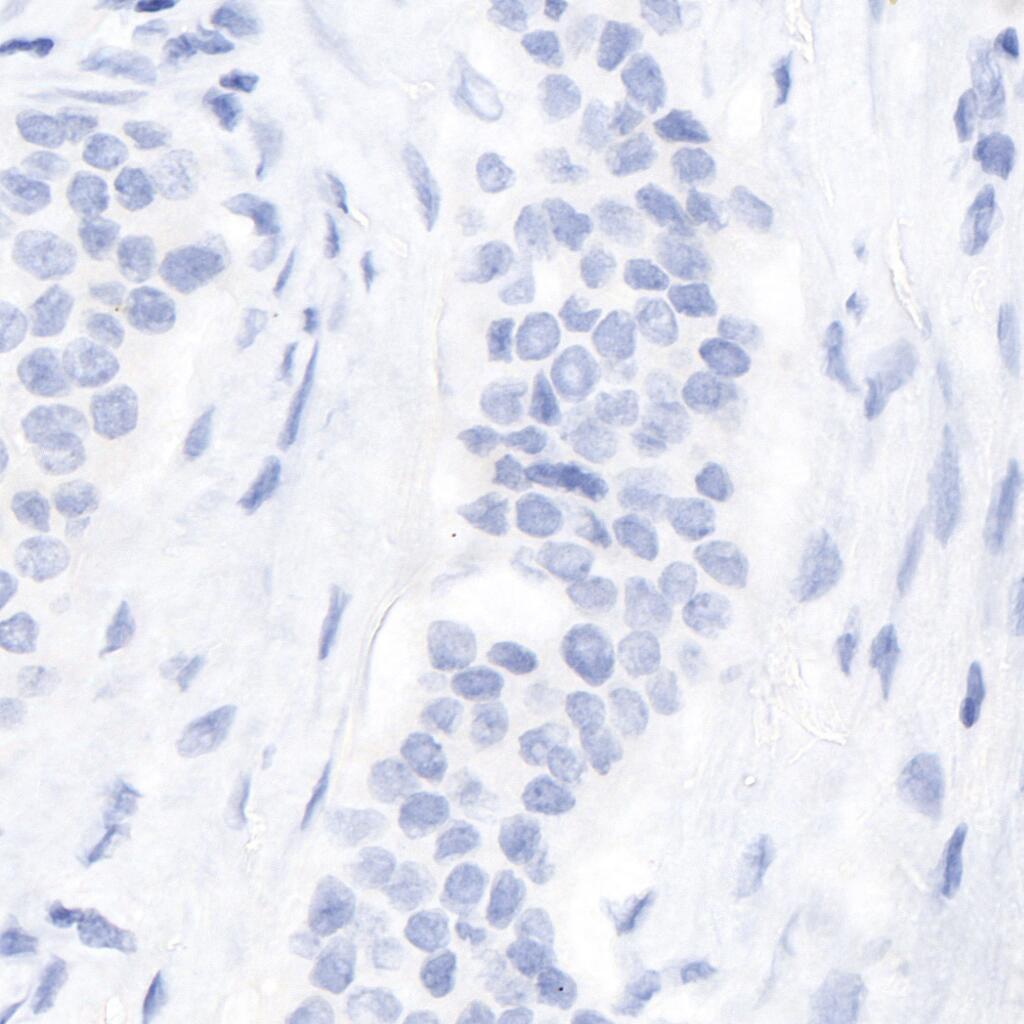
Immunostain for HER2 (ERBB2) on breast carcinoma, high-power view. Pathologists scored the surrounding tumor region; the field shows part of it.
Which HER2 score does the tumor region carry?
The region is negative for HER2 by immunohistochemistry (score 0). One field does not decide a patient's score, which is read over all tumor cells in the specimen.